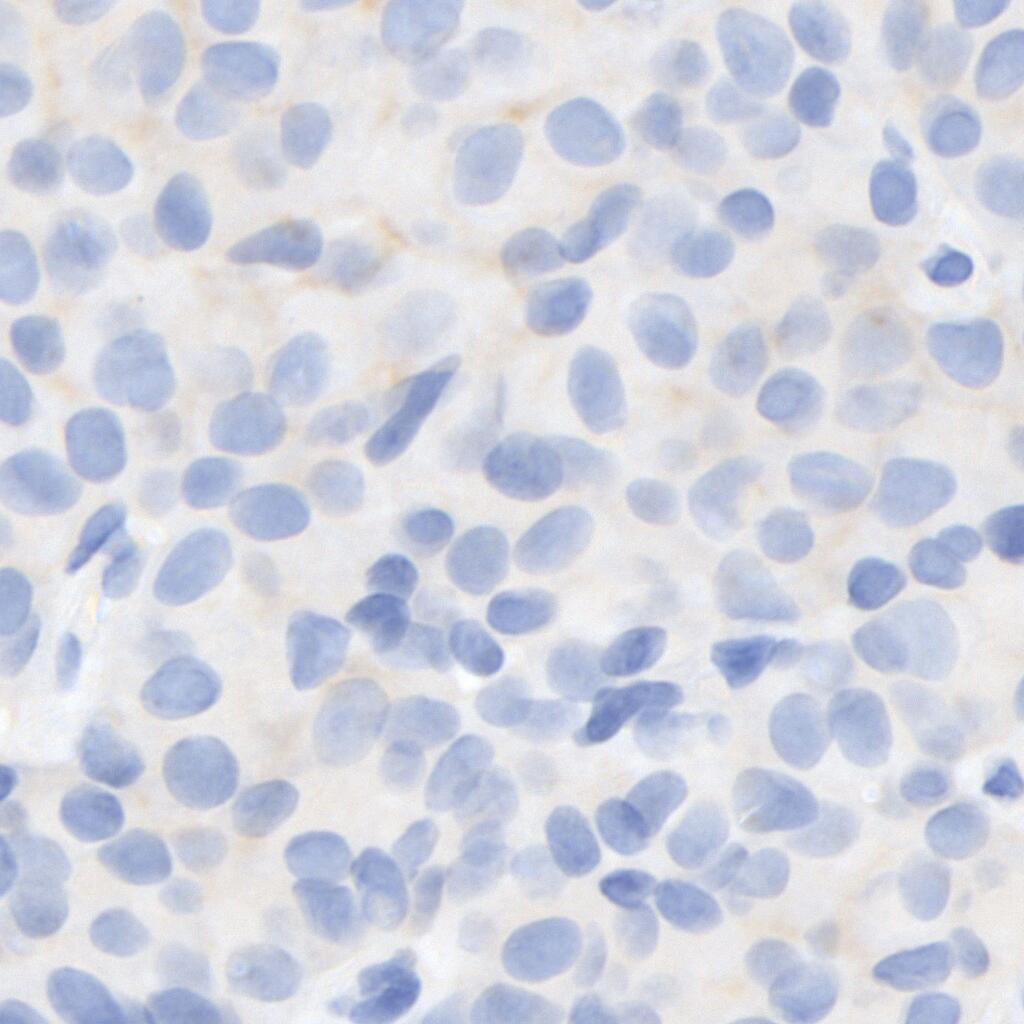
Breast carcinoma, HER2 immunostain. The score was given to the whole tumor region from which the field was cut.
The region is negative for HER2 by immunohistochemistry (score 0). One field does not decide a patient's score, which is read over all tumor cells in the specimen.